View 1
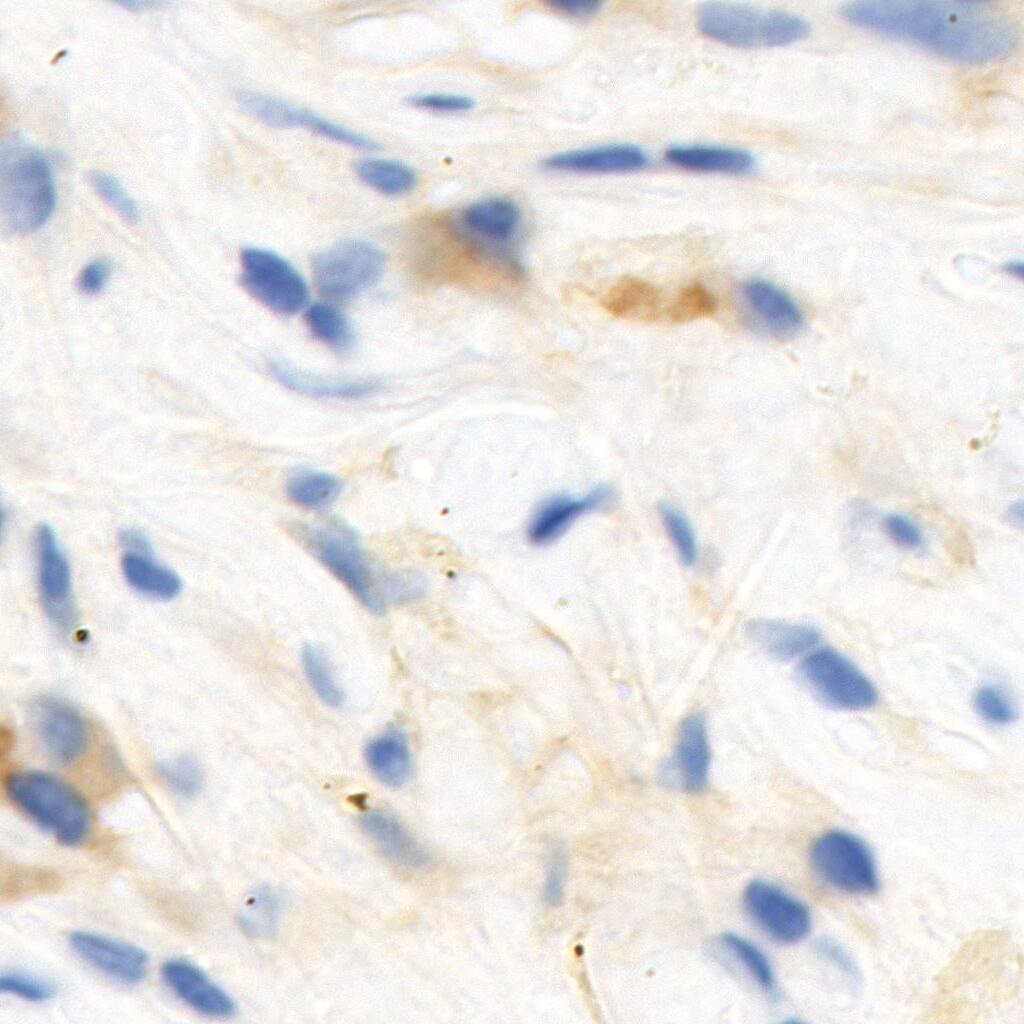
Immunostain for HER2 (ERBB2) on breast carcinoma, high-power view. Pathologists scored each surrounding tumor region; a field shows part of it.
{"region_her2_score": "0", "interpretation": "negative"}
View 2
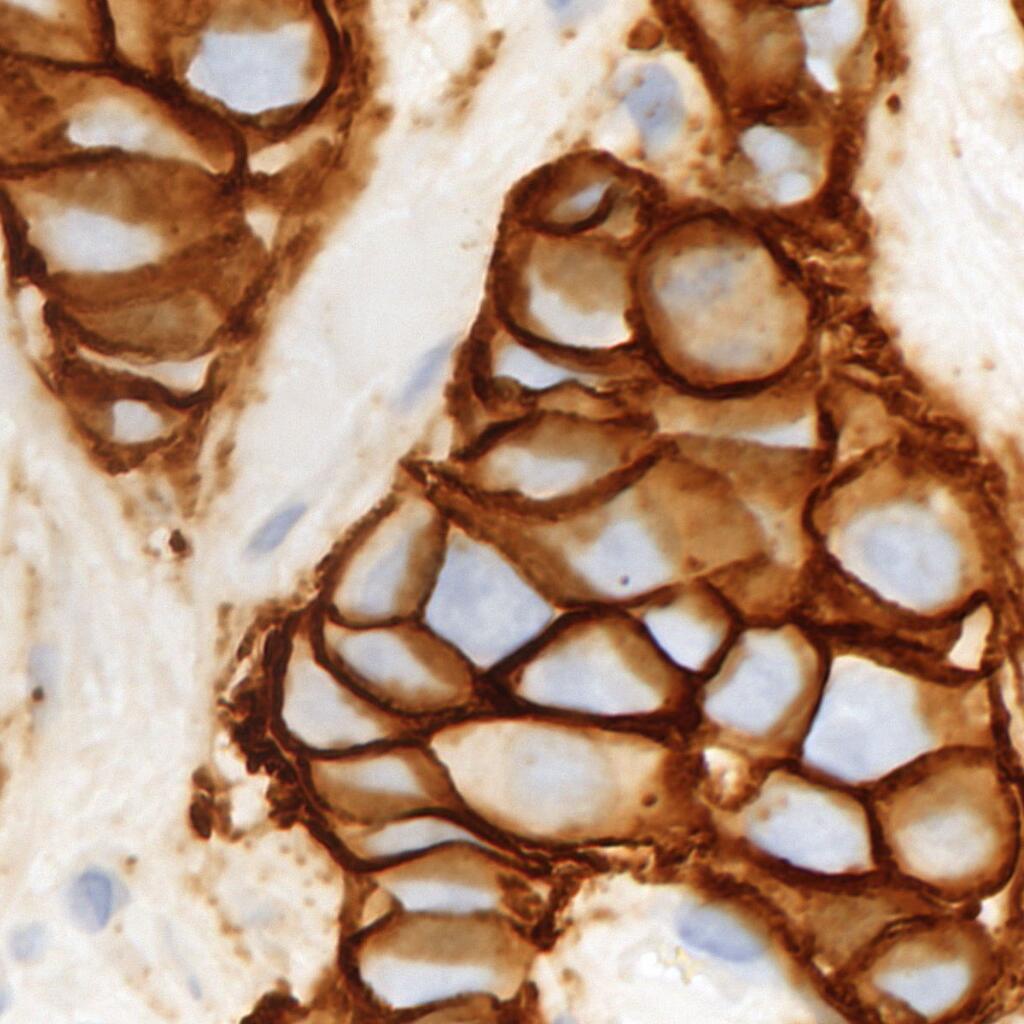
{"region_her2_ihc_score": "3+", "interpretation": "positive"}